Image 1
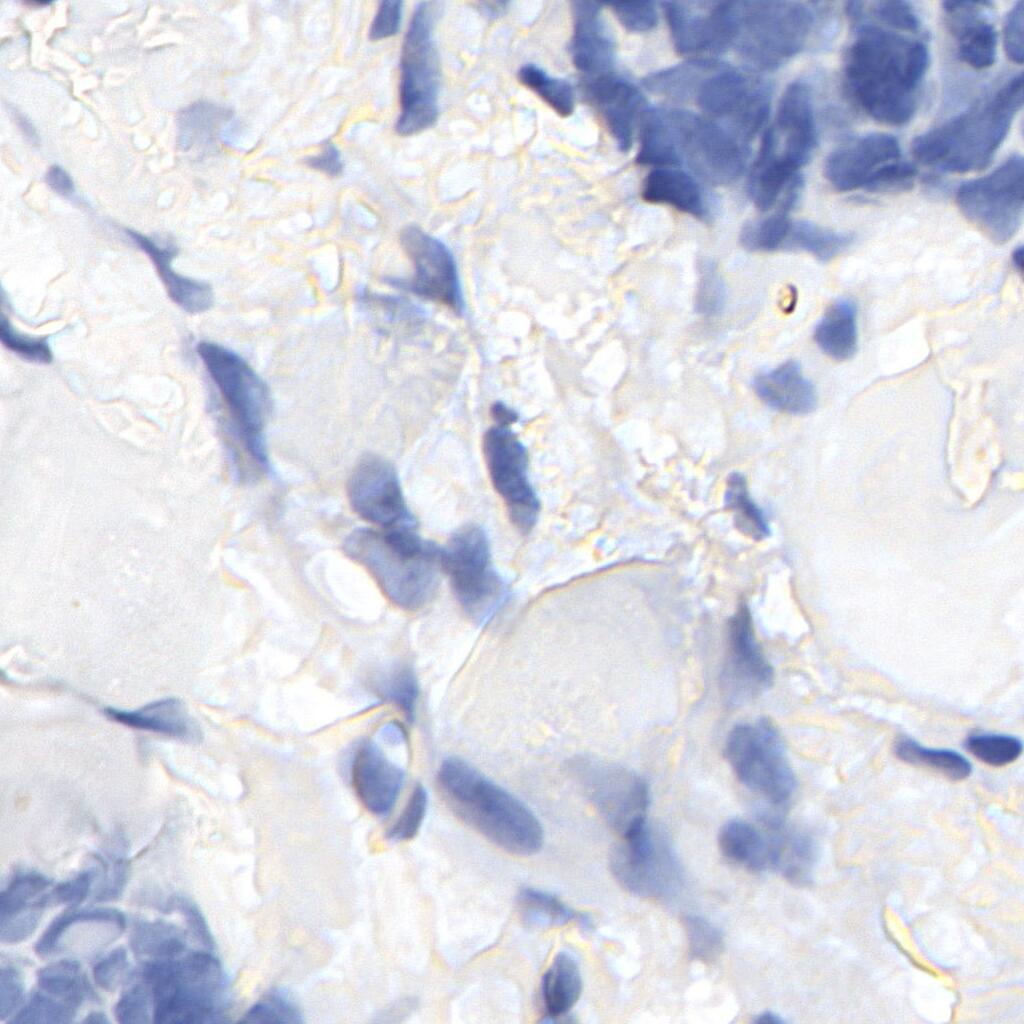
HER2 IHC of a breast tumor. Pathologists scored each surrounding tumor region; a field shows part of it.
HER2 score of the region: 0
Interpretation: negative
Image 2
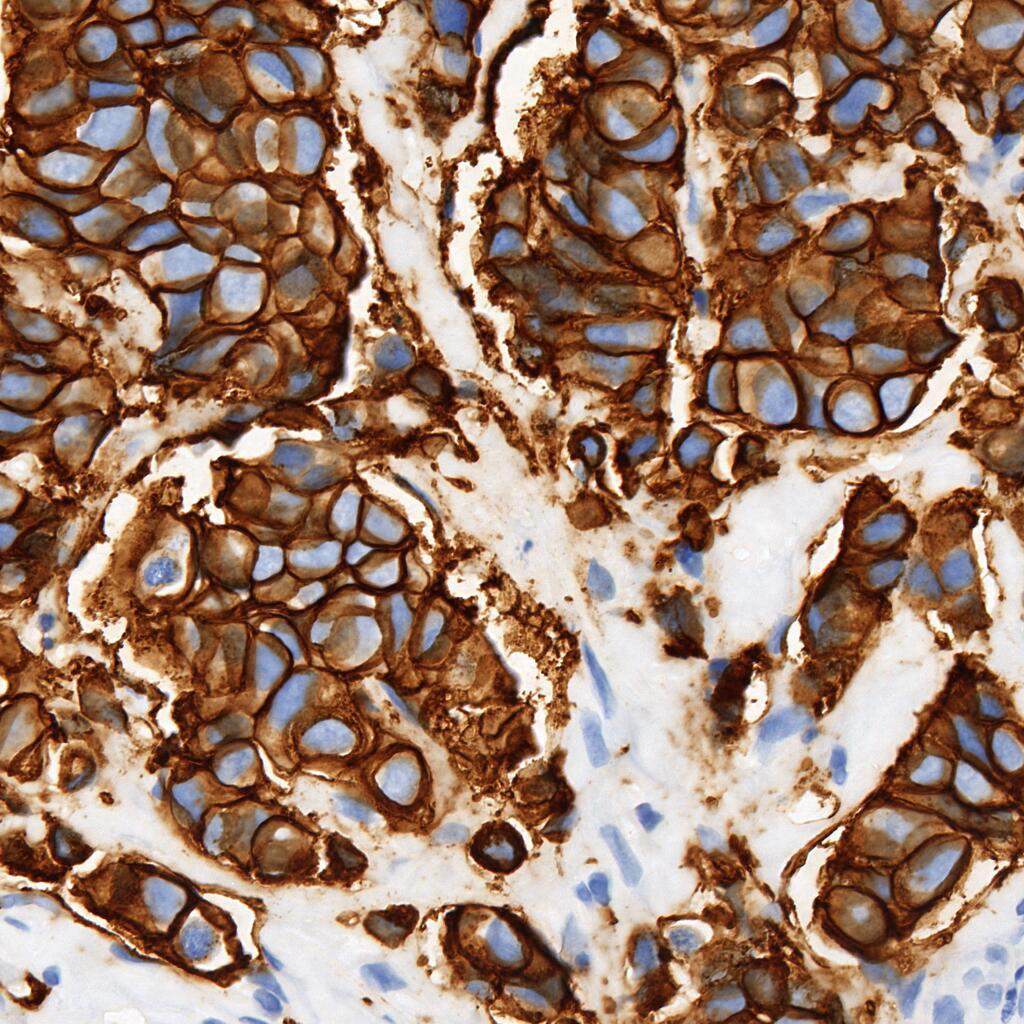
HER2 score of the region: 3+
Interpretation: positive
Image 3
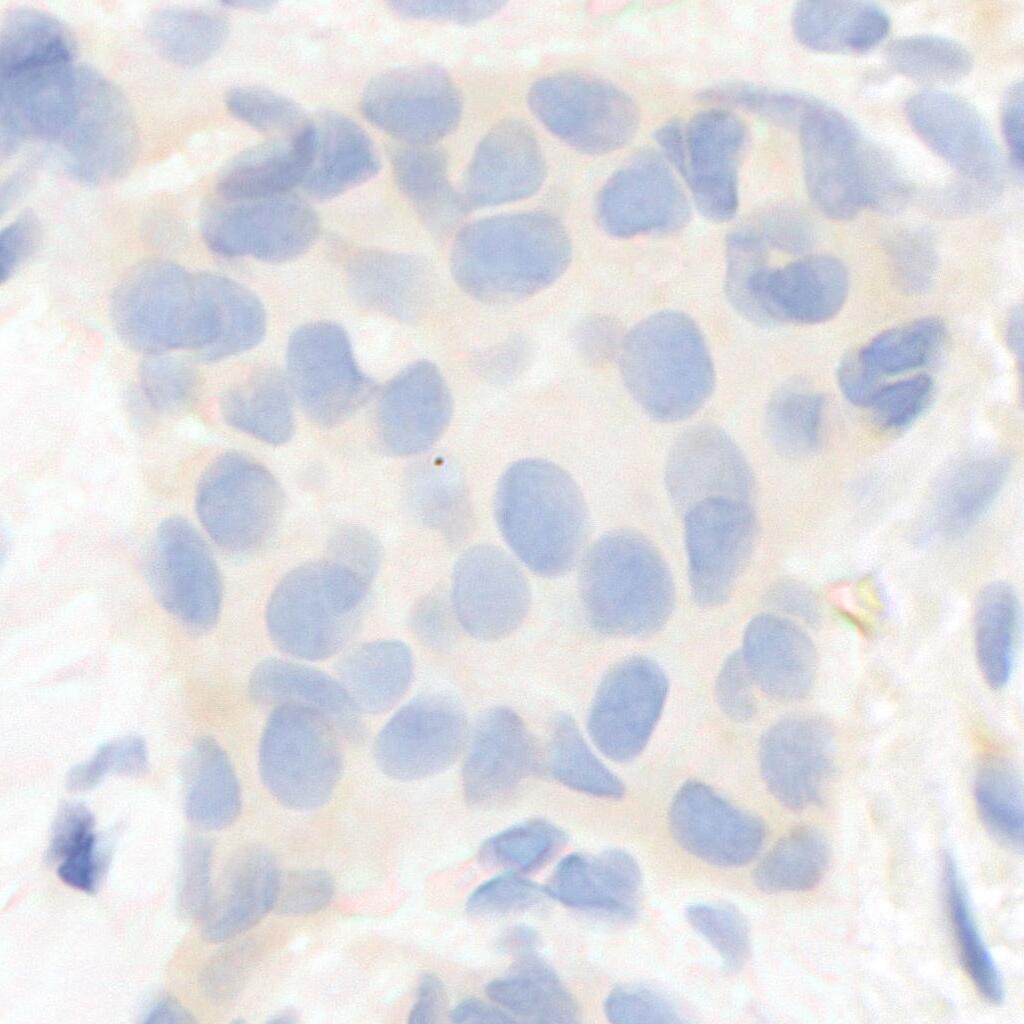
HER2 score of the region: 0
Interpretation: negative
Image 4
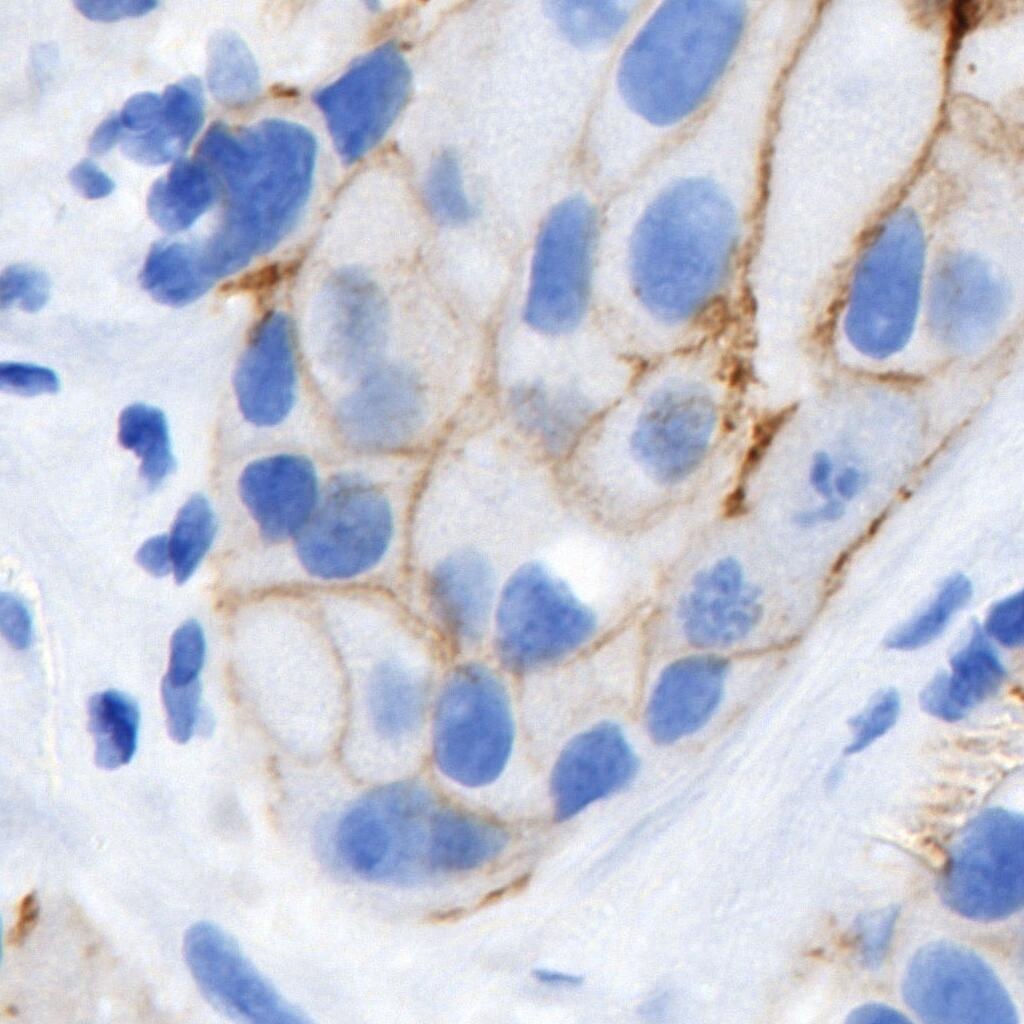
IHC score of the tumor region: 2+
Interpretation: equivocal